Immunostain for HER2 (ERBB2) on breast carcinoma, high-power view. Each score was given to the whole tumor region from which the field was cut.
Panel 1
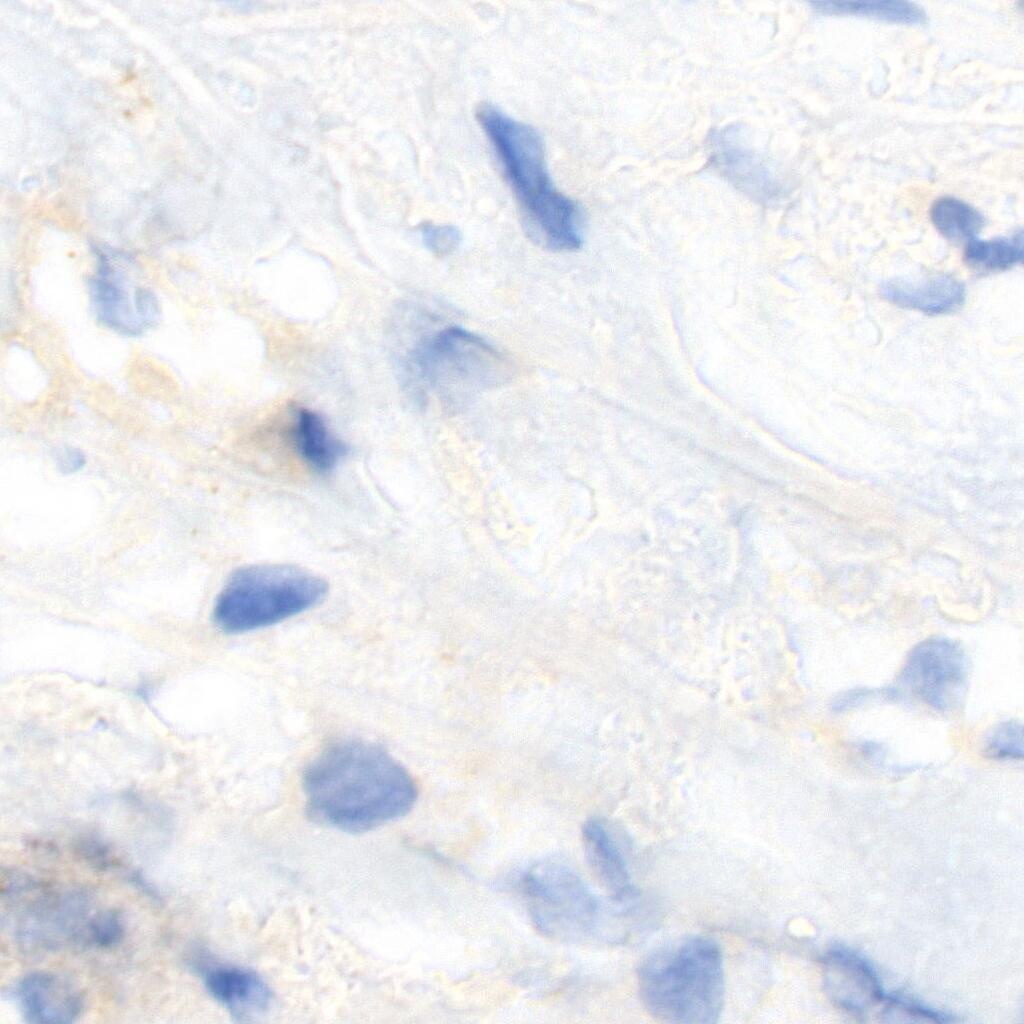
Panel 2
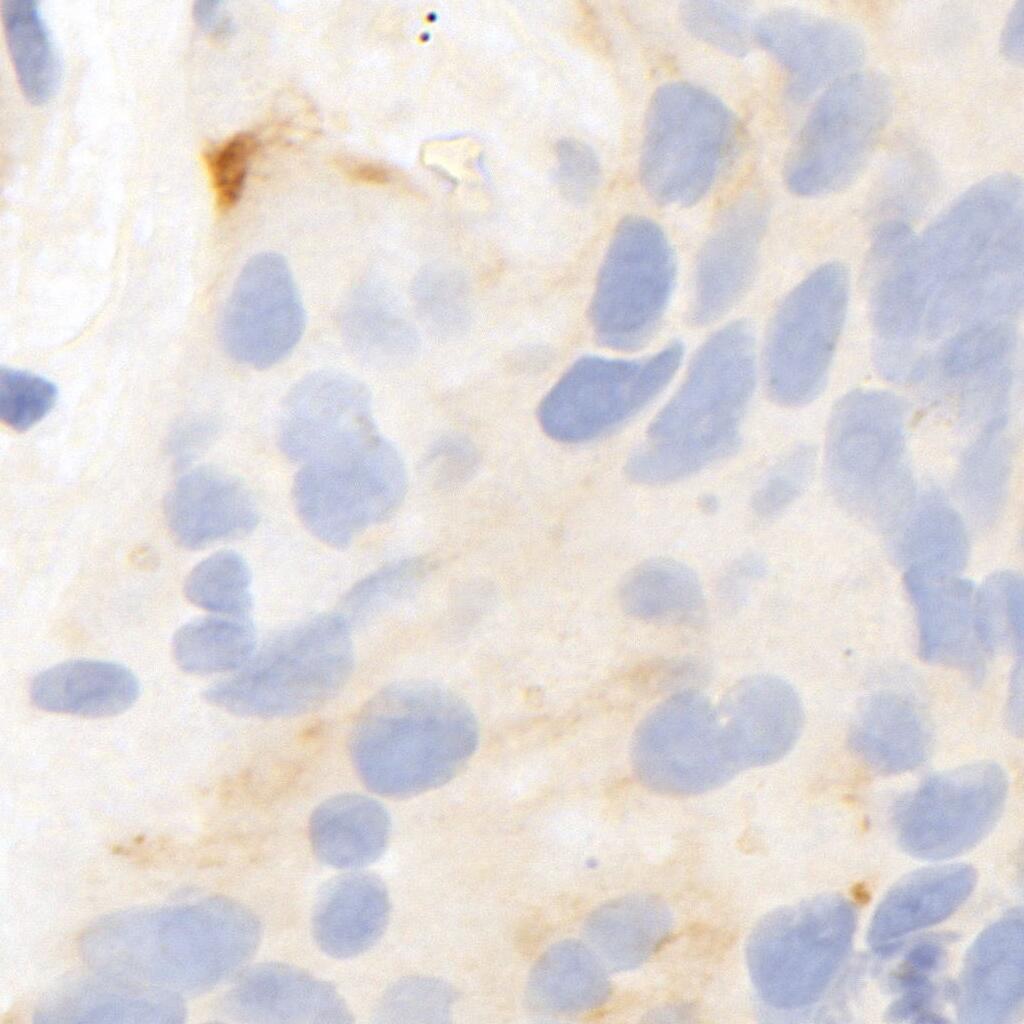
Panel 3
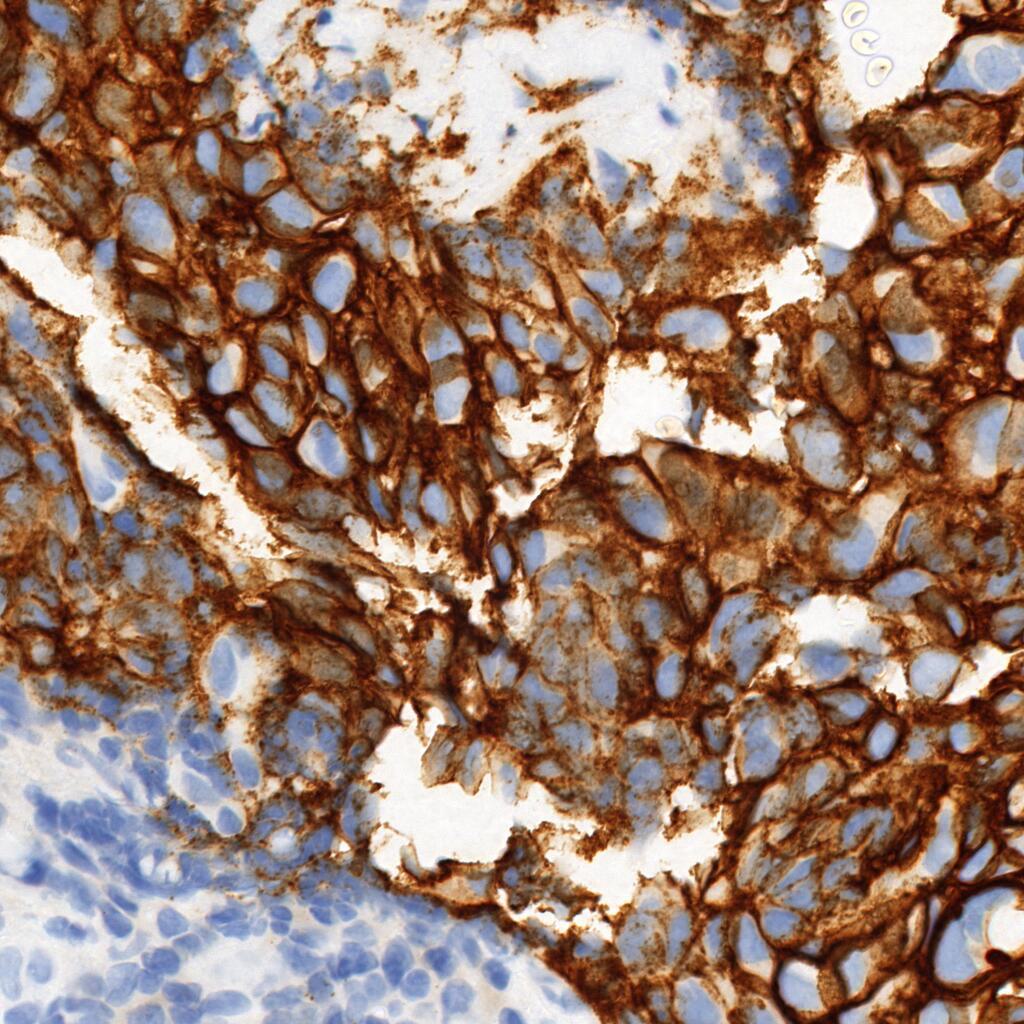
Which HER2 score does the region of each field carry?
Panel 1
Region's HER2 IHC score: 0, negative.
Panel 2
The region scores 1+, which is negative.
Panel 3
The region is positive for HER2 by immunohistochemistry (score 3+).